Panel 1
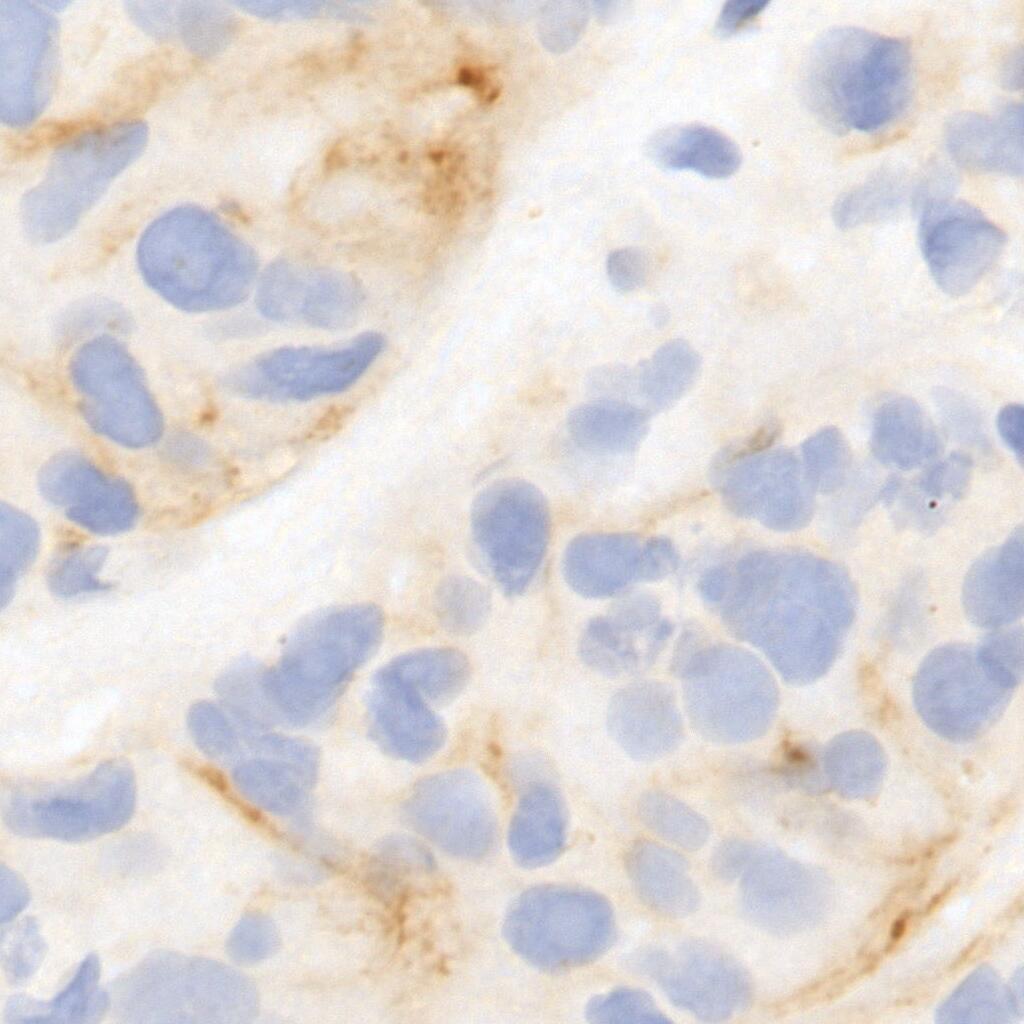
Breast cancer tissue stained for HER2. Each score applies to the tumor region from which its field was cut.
Region's HER2 IHC score: 1+ (negative).
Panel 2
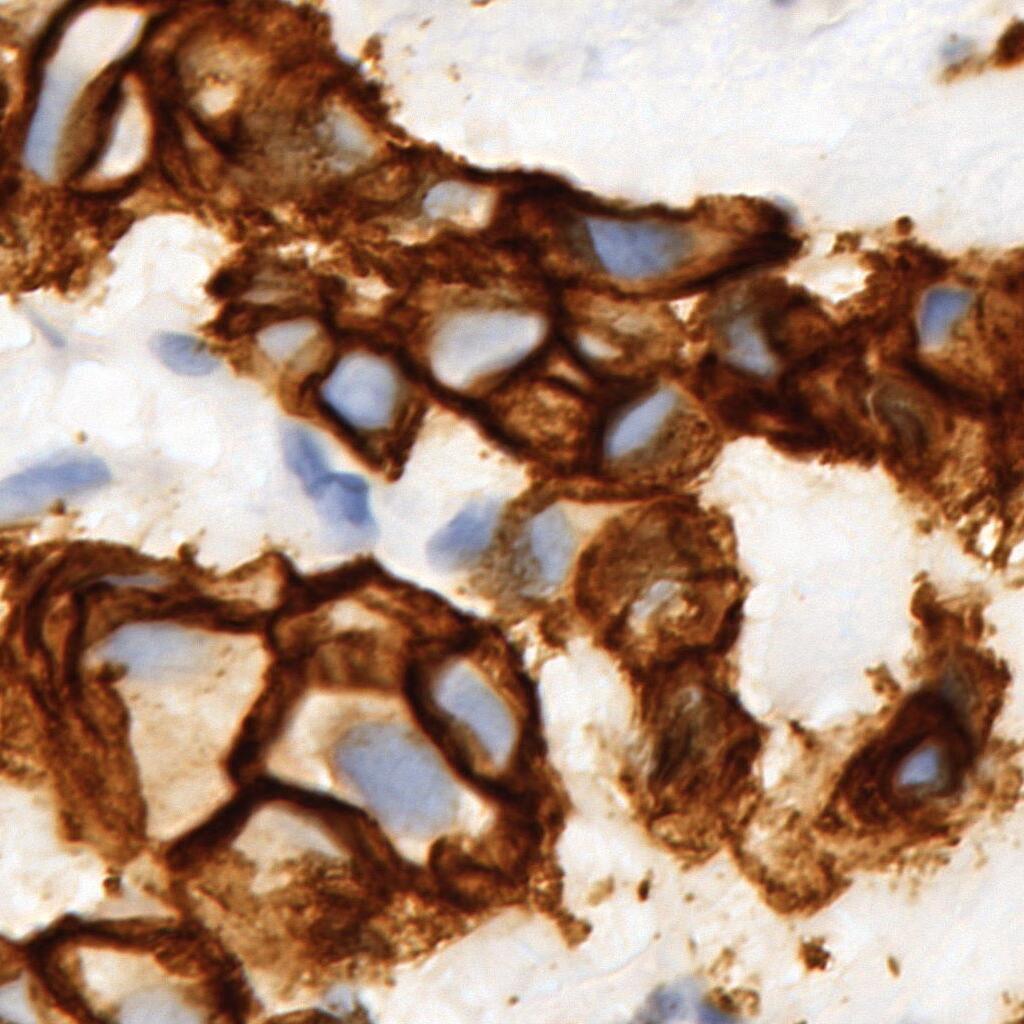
HER2 score of the region: 3+, positive. This score means intense, complete circumferential membrane staining in over 10% of tumor cells.